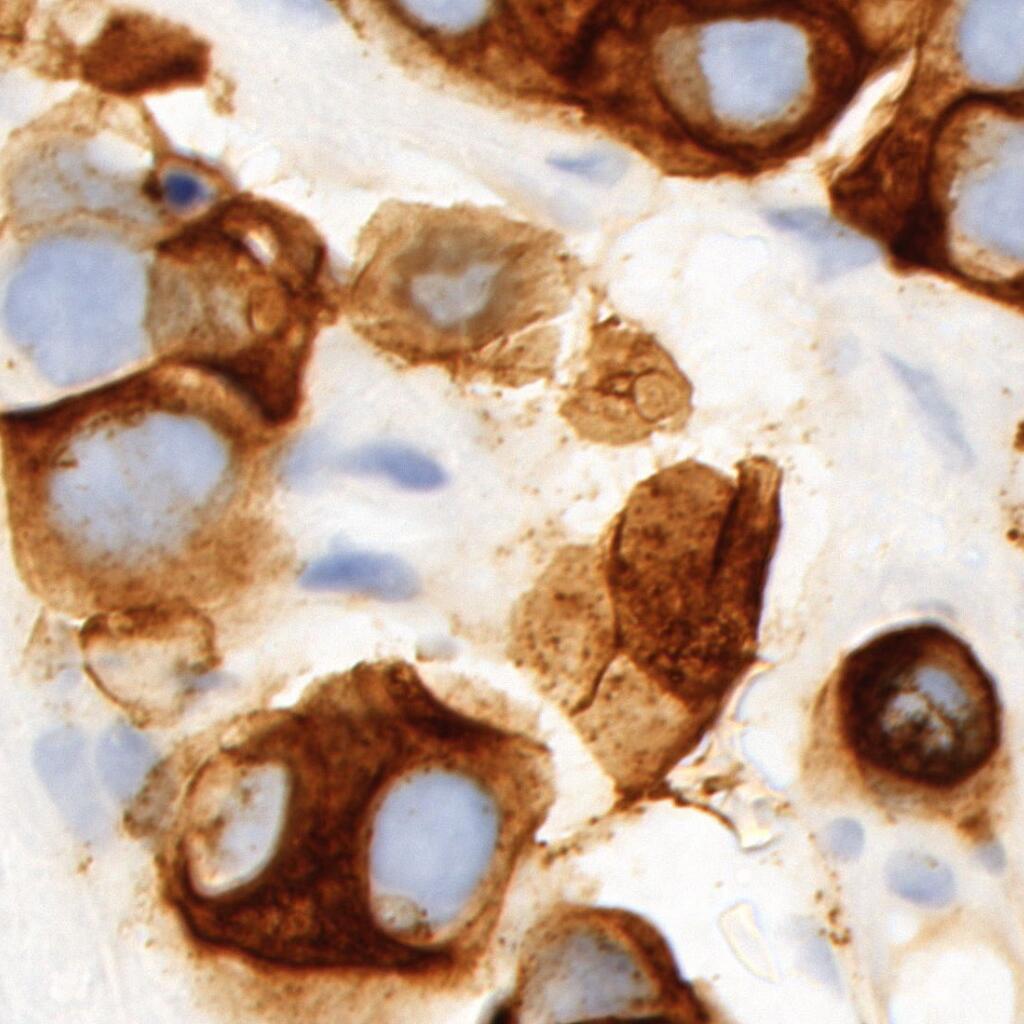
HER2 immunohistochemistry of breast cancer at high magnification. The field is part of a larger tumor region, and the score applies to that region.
HER2 score of the region: 3+ (positive).